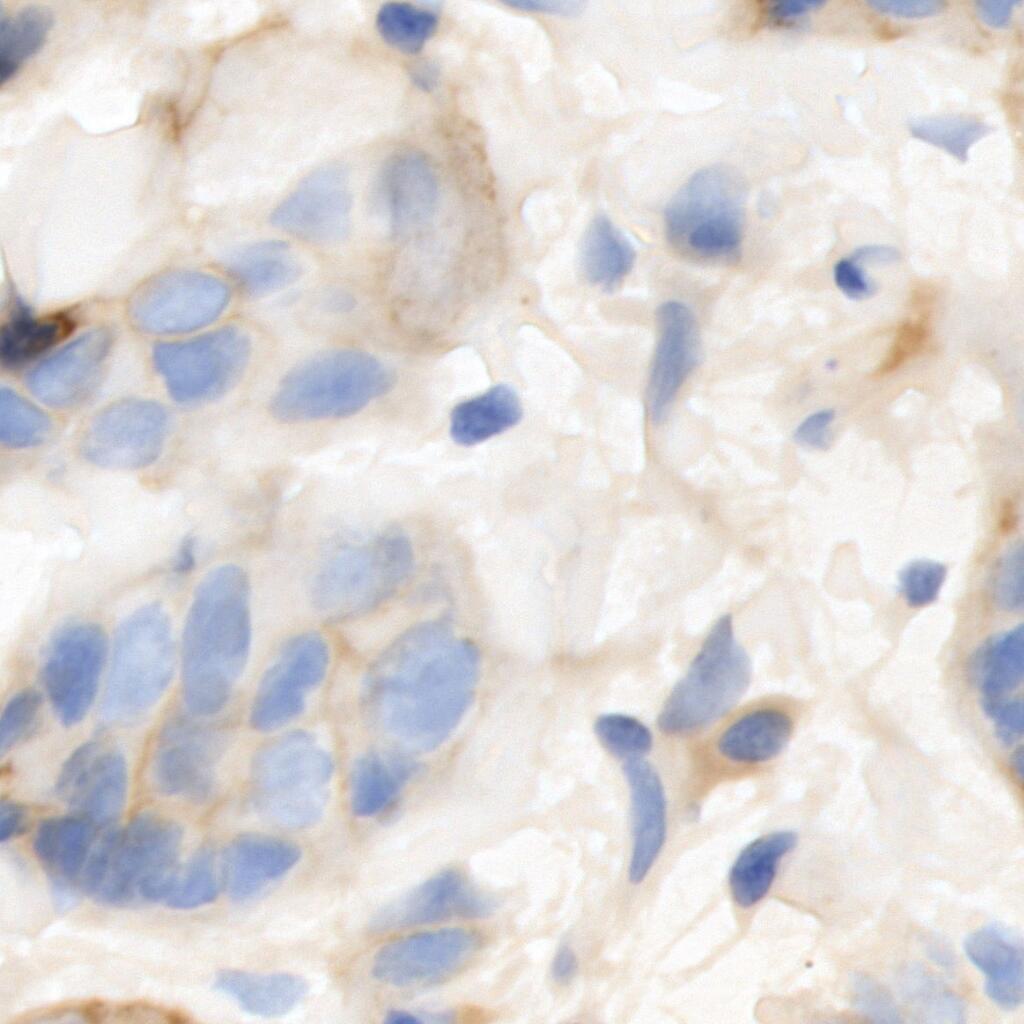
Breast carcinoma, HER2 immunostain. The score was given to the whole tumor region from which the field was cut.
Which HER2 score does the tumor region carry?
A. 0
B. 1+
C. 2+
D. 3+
B. 1+